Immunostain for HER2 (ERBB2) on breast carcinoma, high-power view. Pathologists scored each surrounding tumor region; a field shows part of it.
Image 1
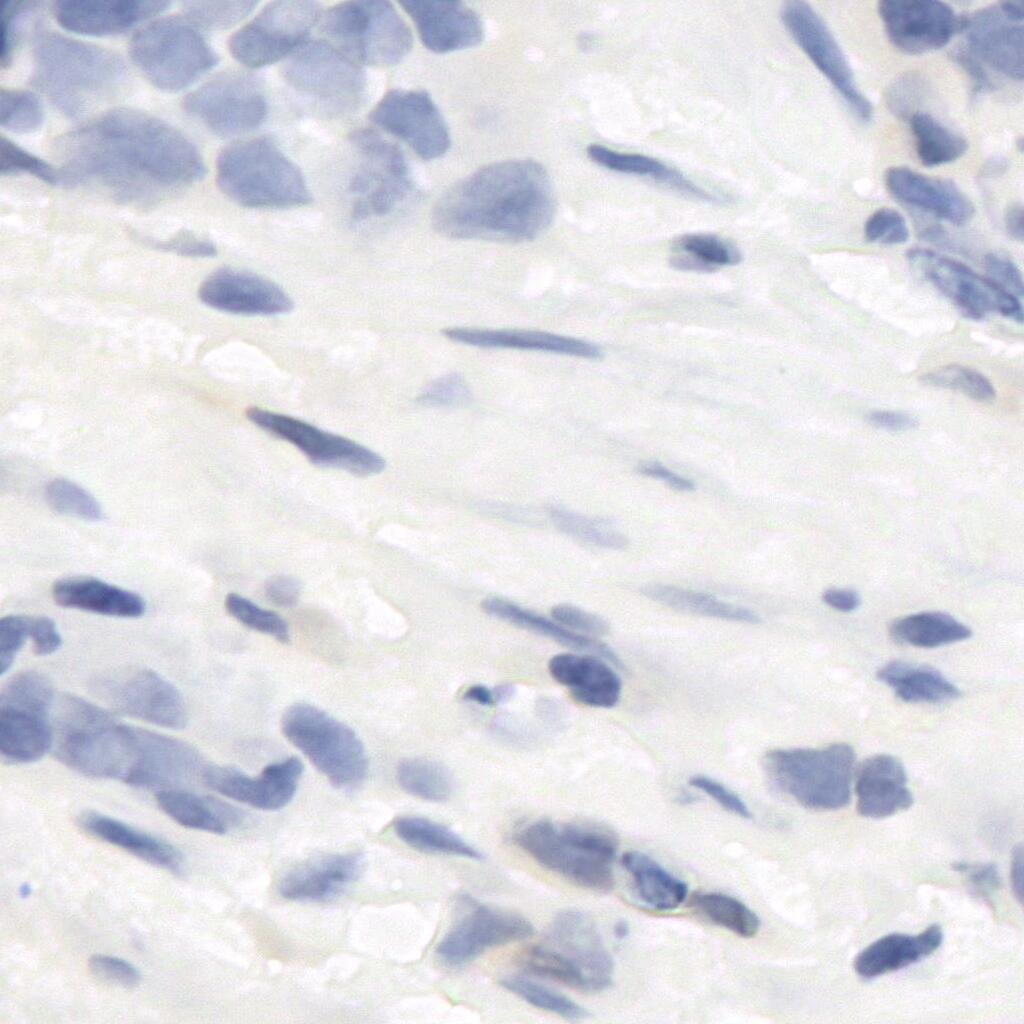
Region's HER2 IHC score: 0
Interpretation: negative
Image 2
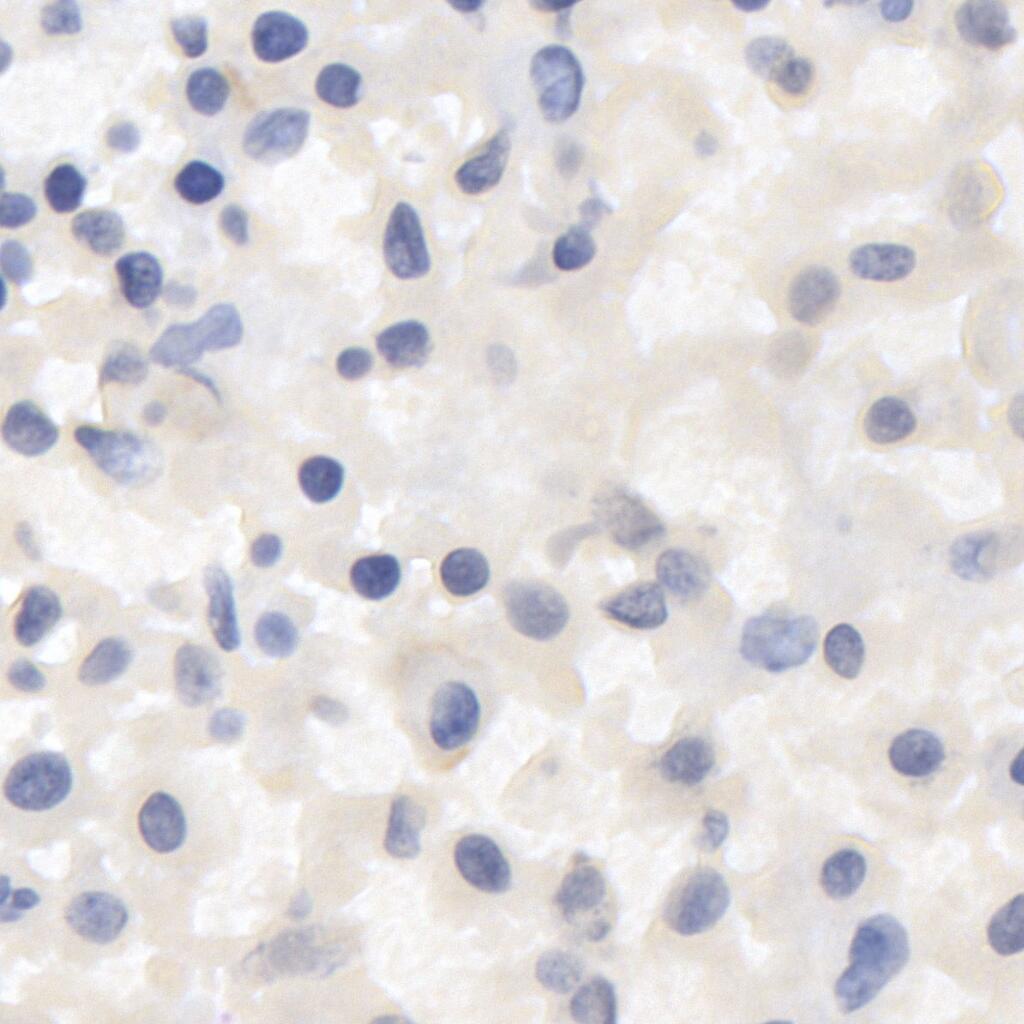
Region's HER2 IHC score: 0
Interpretation: negative
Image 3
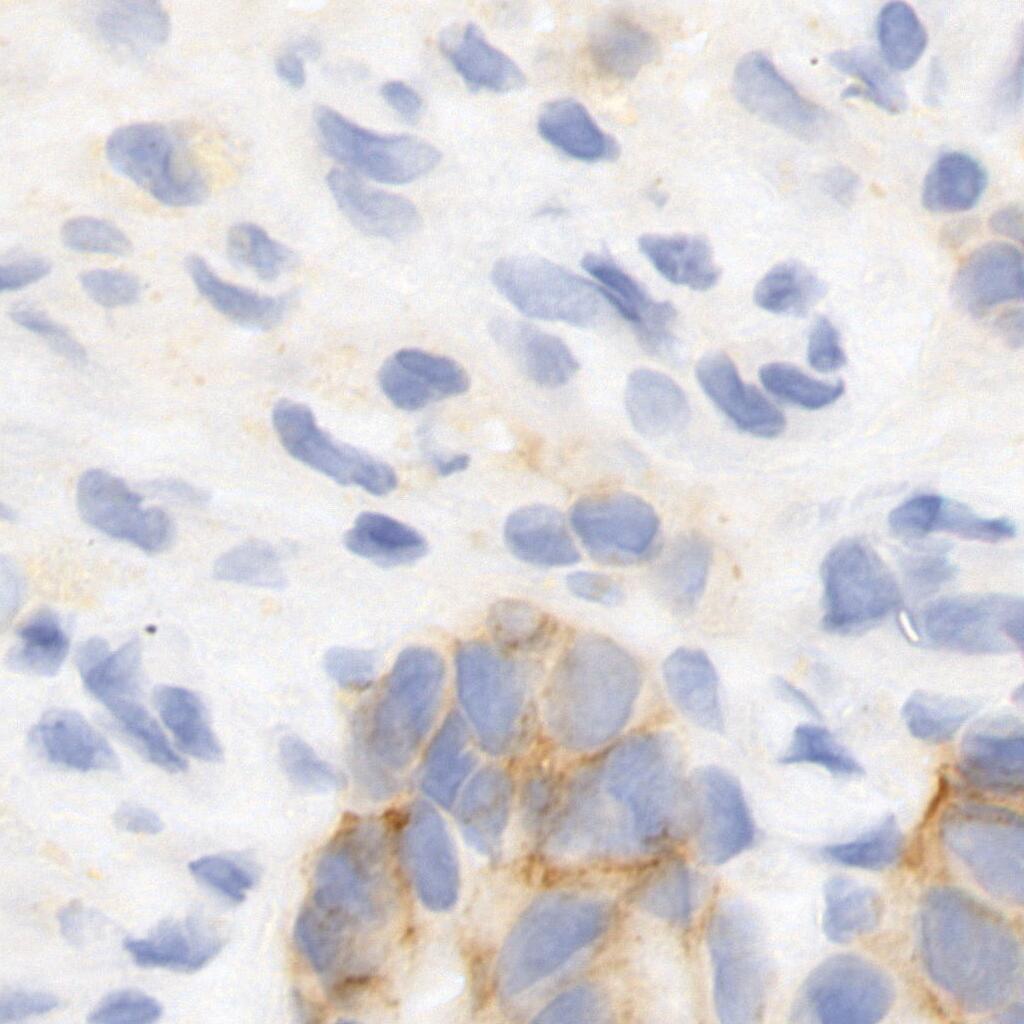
HER2 score of the region: 1+
Interpretation: negative
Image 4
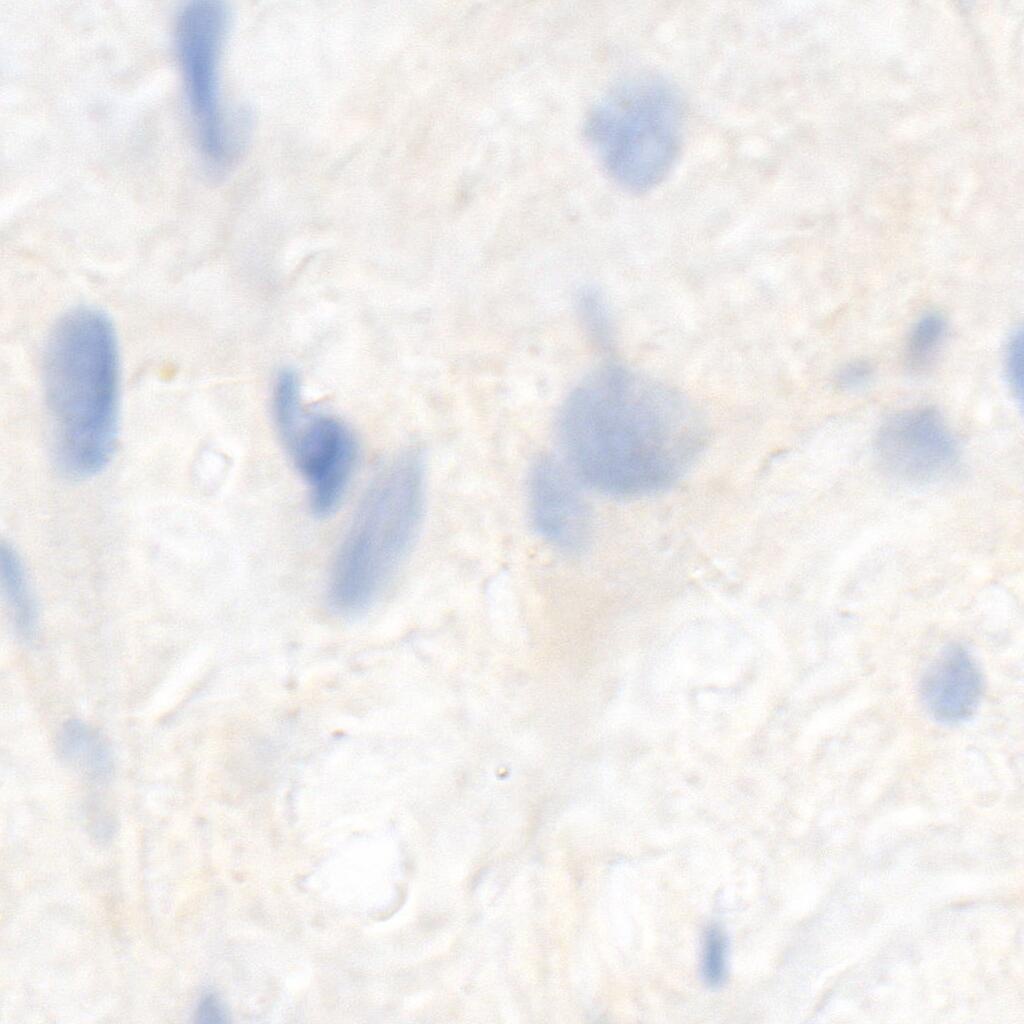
Region's HER2 IHC score: 0
Interpretation: negative